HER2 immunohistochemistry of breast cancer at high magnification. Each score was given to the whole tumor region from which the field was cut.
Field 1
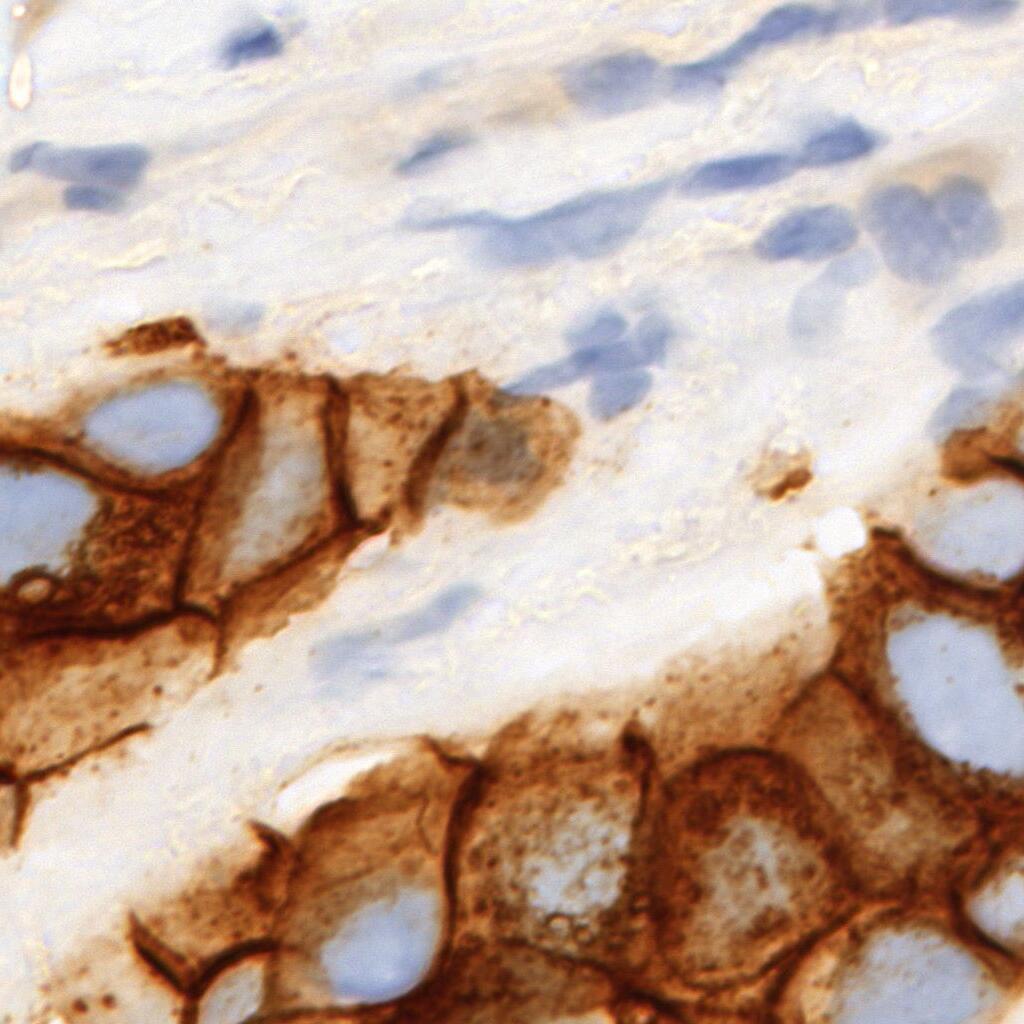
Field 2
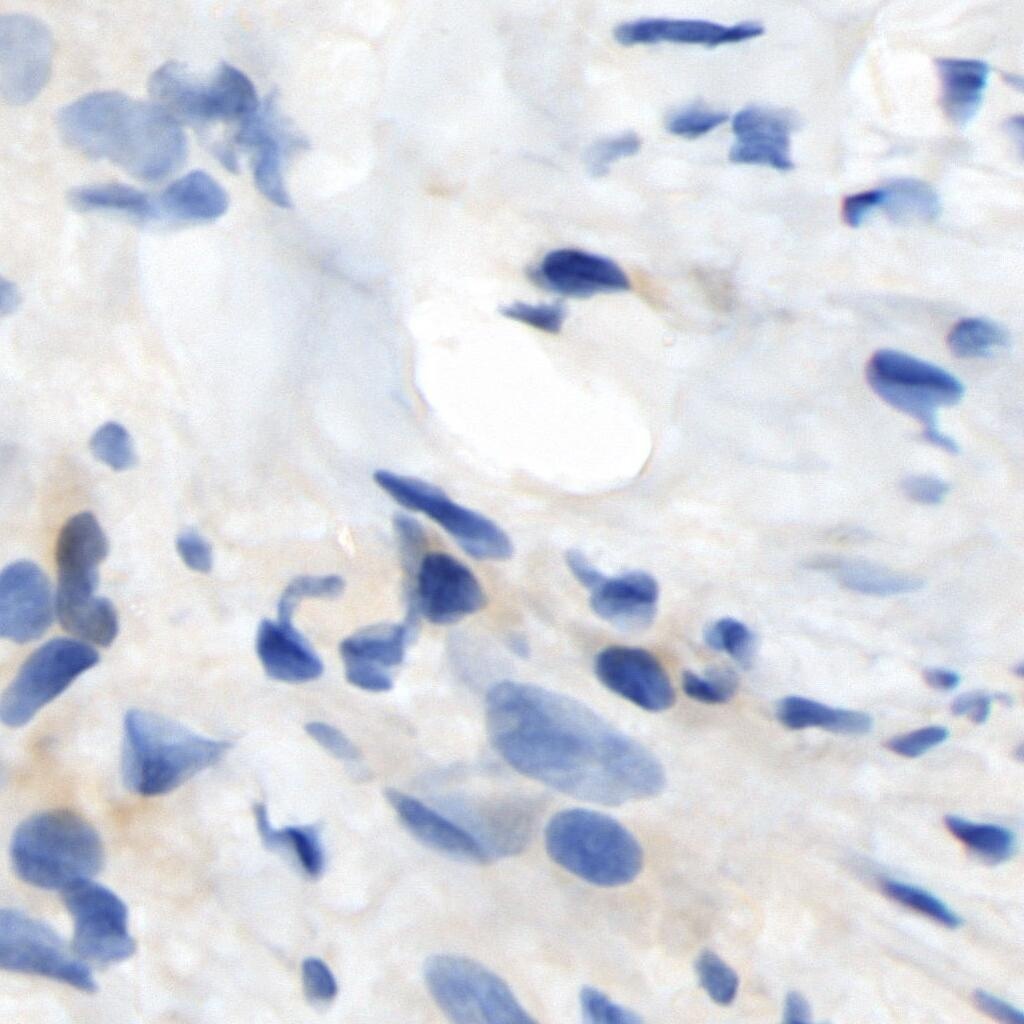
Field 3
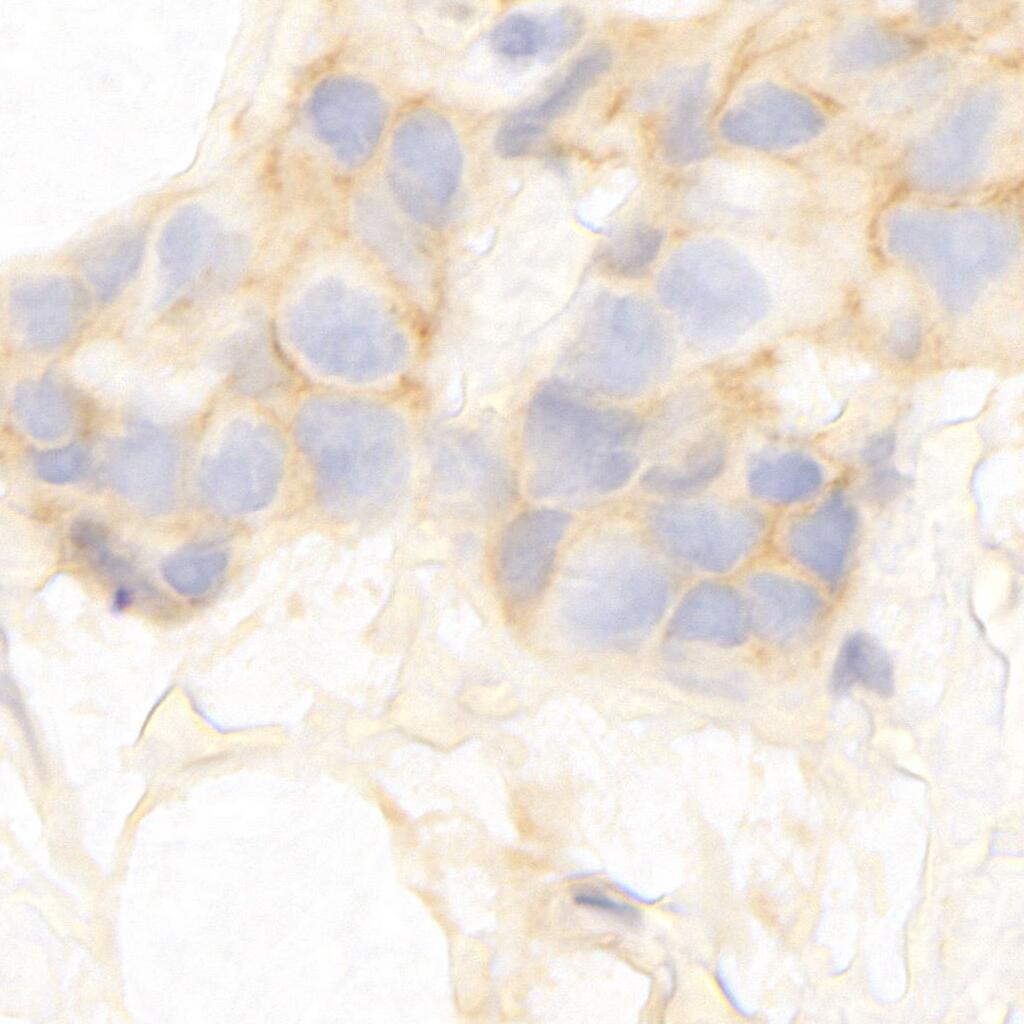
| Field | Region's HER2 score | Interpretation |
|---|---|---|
| 1 | 3+ | positive |
| 2 | 0 | negative |
| 3 | 1+ | negative |